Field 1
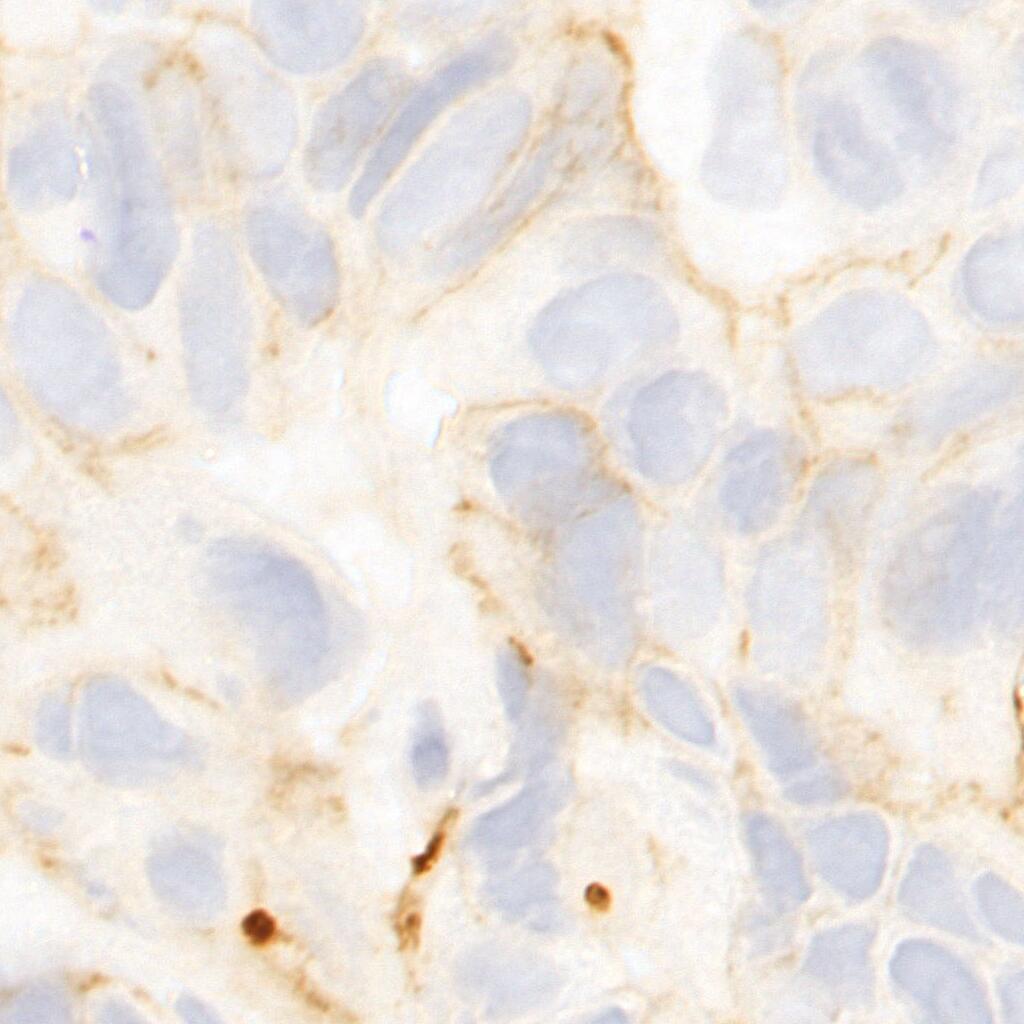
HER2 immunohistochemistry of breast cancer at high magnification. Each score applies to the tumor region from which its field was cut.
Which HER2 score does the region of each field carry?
IHC score of the tumor region: 1+, negative. This score means faint or weak, incomplete membrane staining. A patient's HER2 score is read over the whole tumor, not one field.
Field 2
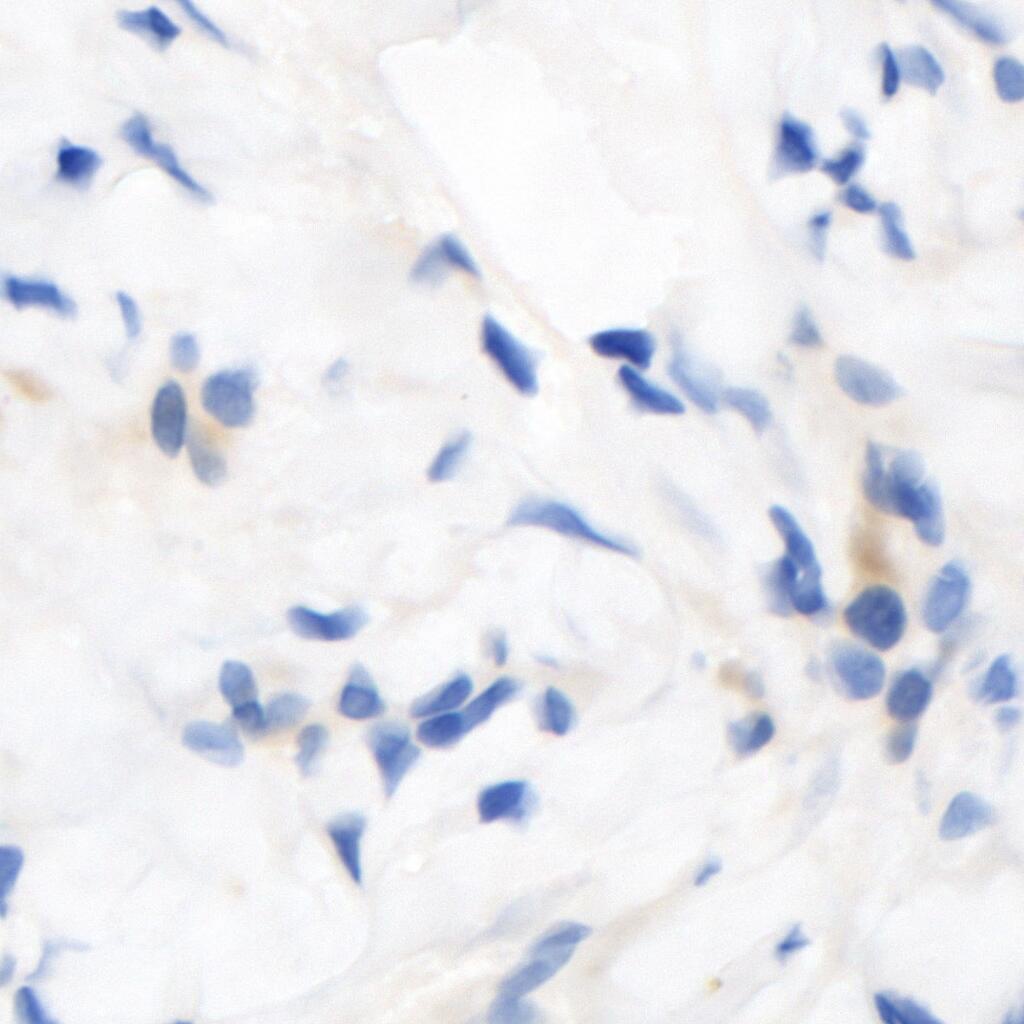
The region is negative for HER2 by immunohistochemistry (score 0).
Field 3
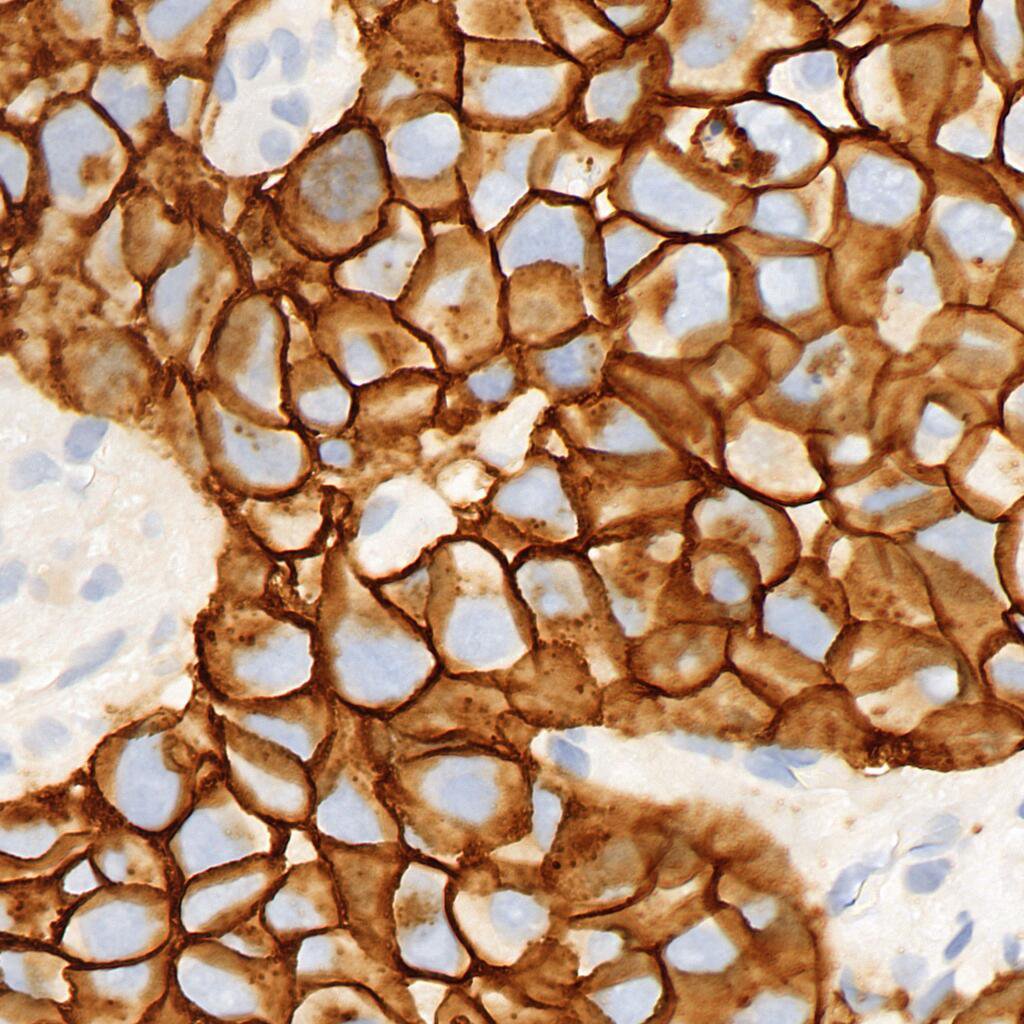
The region is positive for HER2 by immunohistochemistry (score 3+).
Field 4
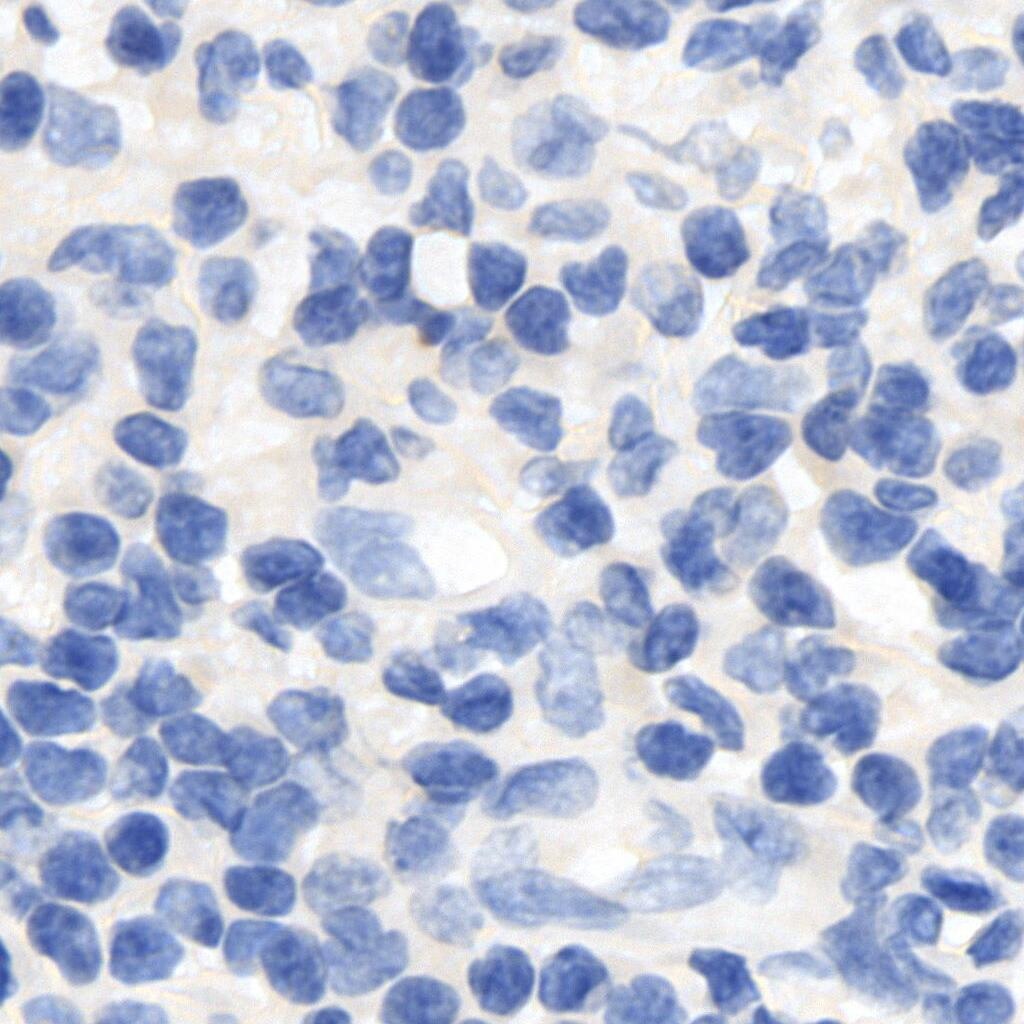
The region scores 0, which is negative.